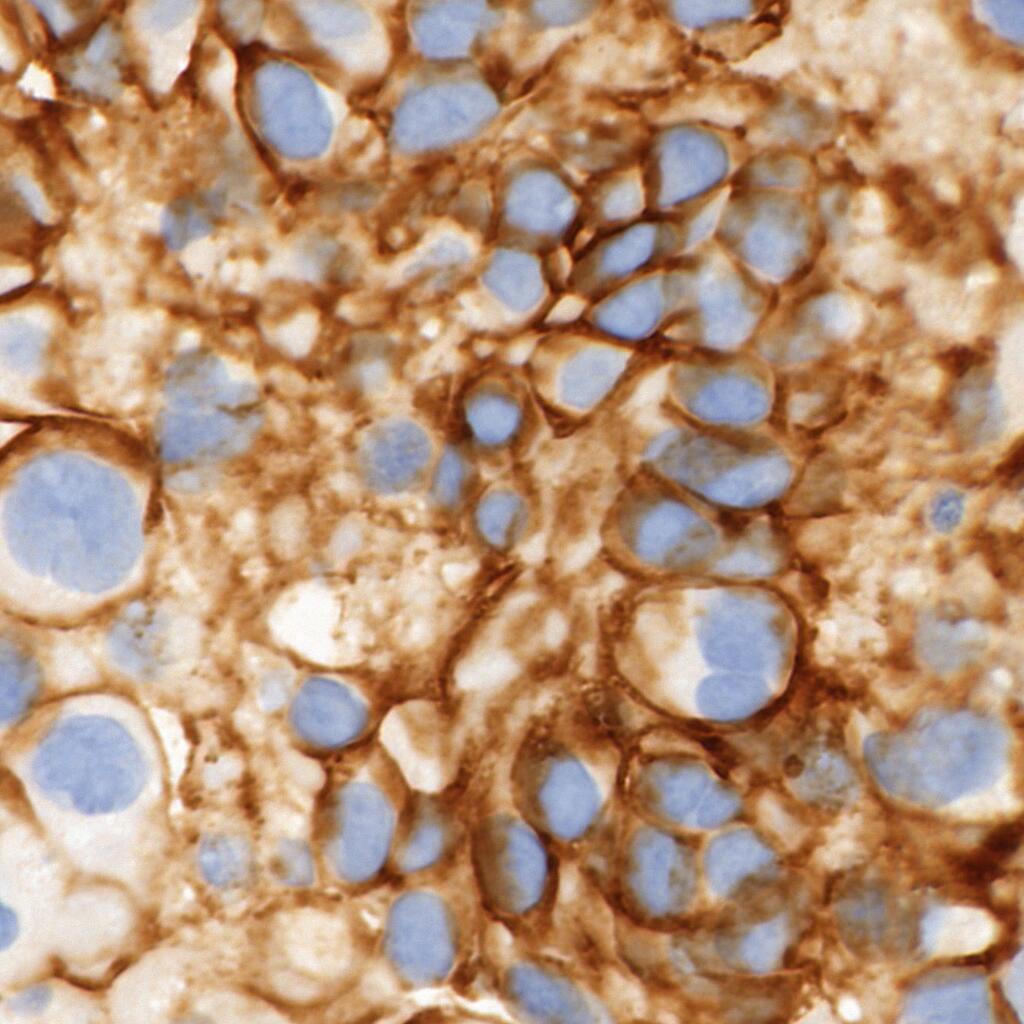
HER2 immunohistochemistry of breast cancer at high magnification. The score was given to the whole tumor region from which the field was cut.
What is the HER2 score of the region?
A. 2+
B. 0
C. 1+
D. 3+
D. 3+